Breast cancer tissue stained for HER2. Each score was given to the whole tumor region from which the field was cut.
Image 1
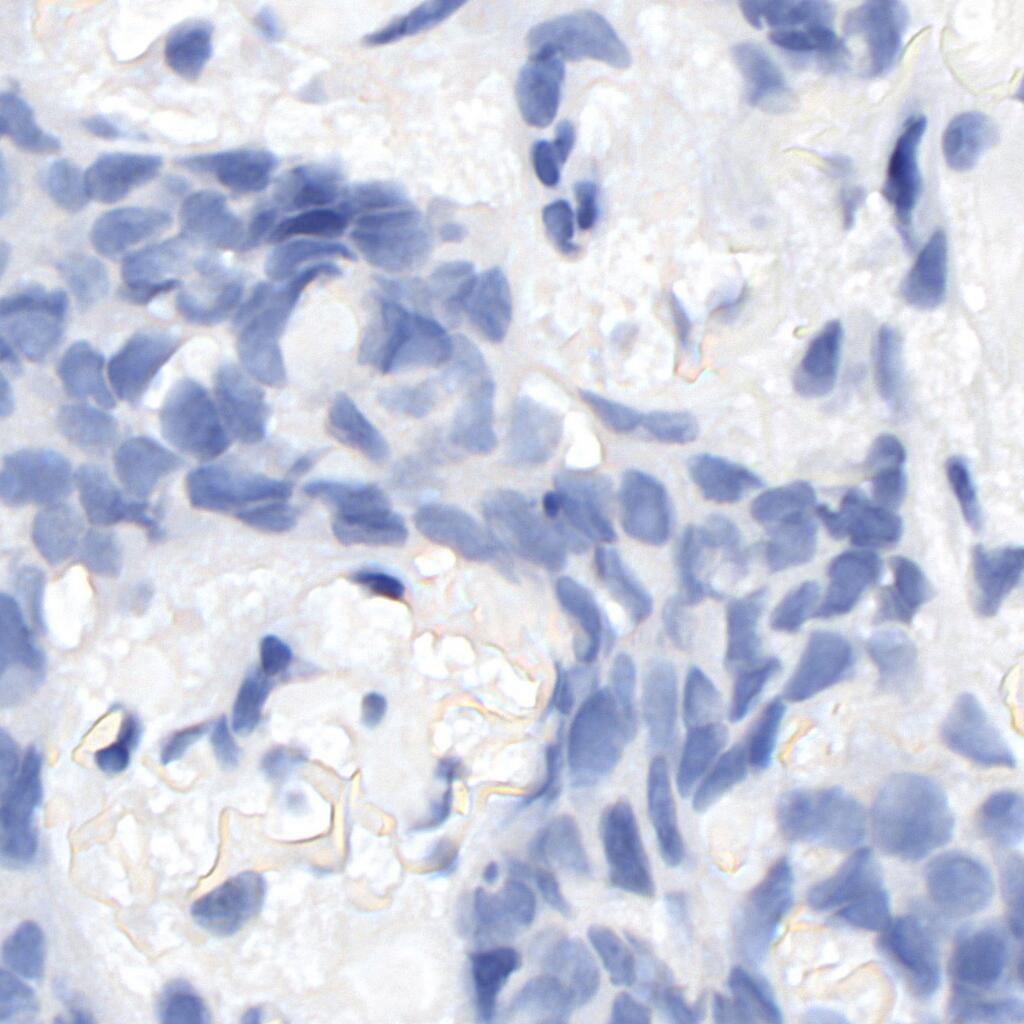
IHC score of the tumor region: 0, negative. A patient's HER2 score is read over the whole tumor, not one field.
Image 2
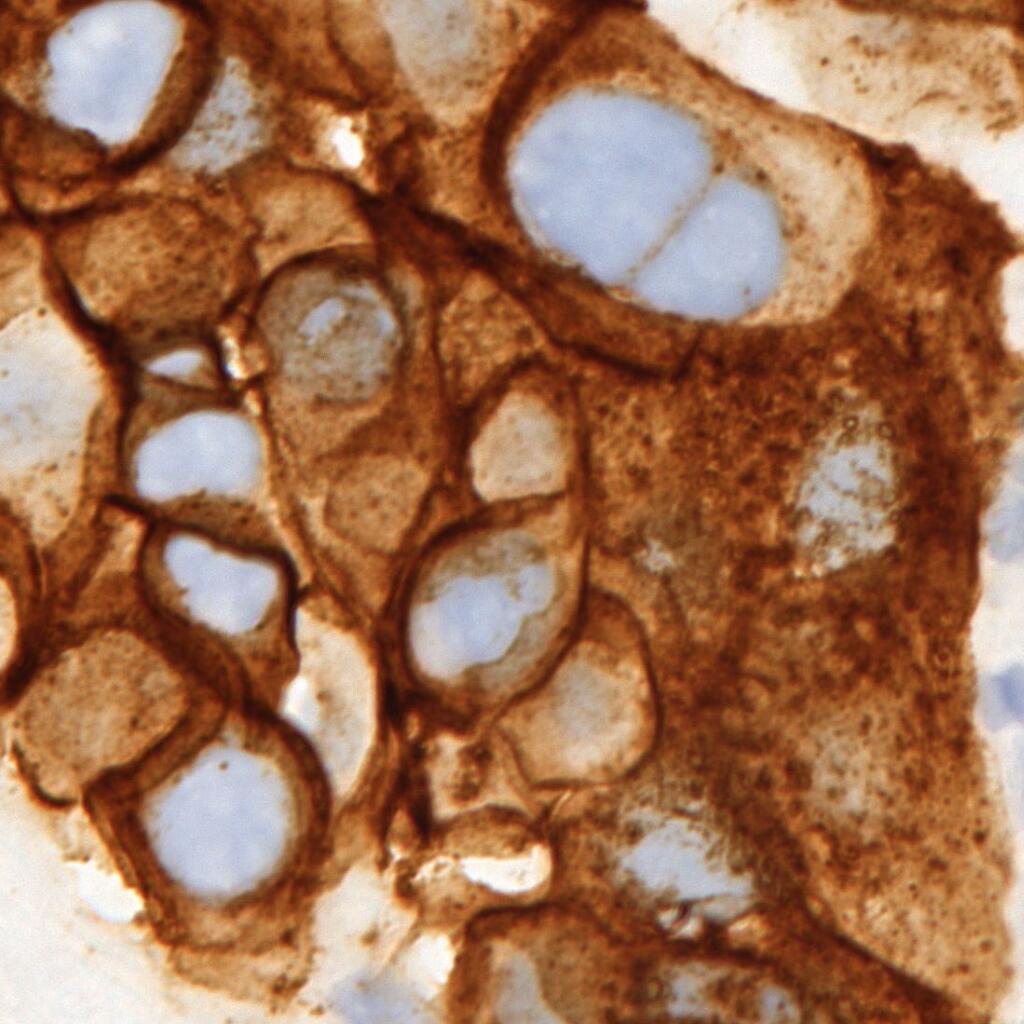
HER2 score of the region: 3+ (positive).